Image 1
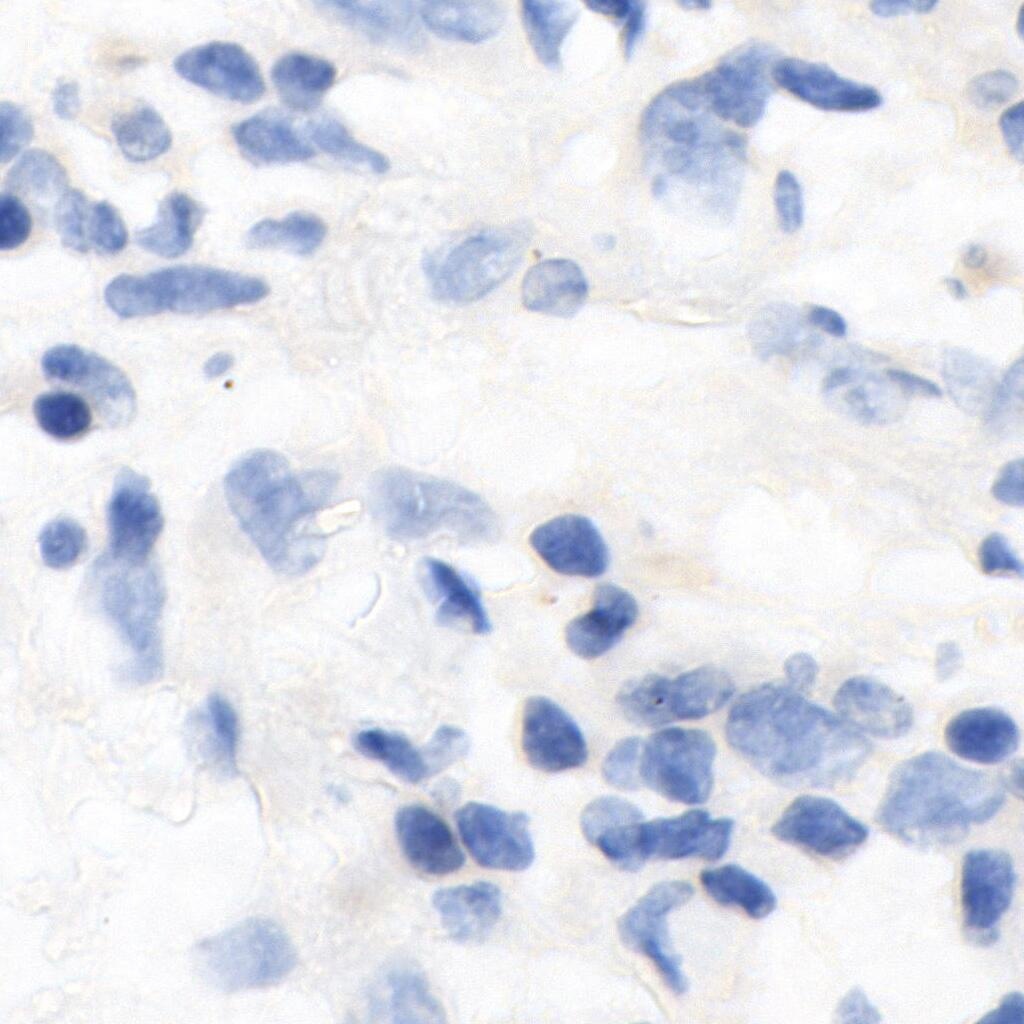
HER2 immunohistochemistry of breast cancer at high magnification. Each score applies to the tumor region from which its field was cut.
The region scores 0, which is negative.
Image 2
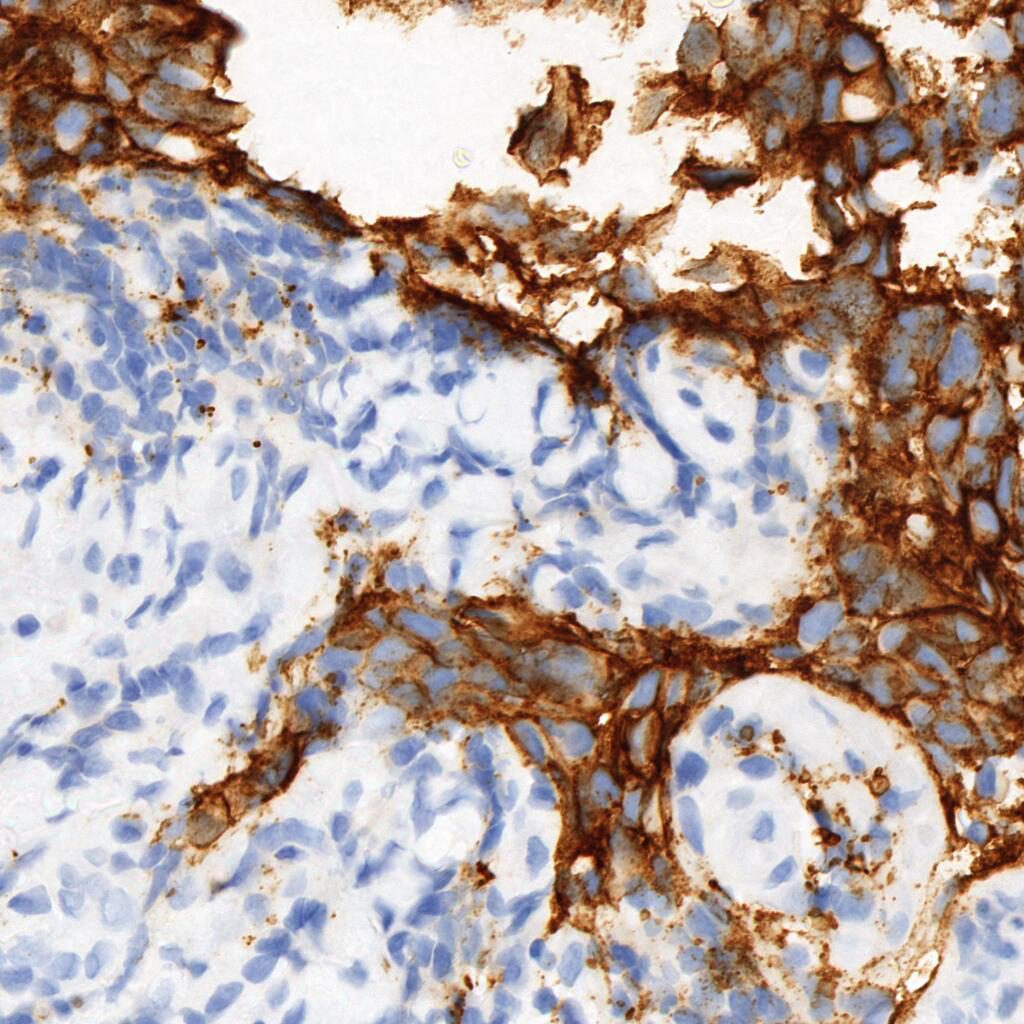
The region scores 3+, a score defined as strong, complete circumferential membrane staining in more than 10% of tumor cells. The result is positive.